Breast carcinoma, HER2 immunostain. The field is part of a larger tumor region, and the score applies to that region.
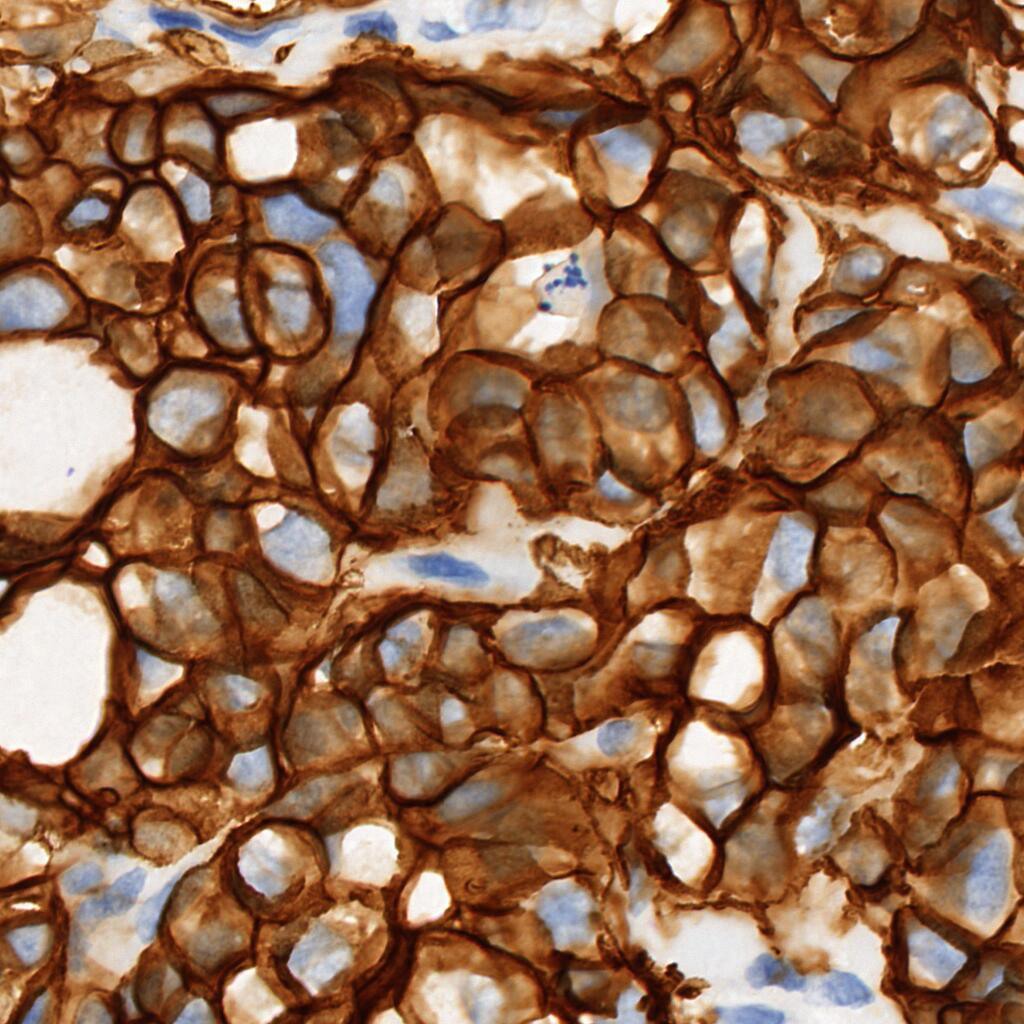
Region's HER2 IHC score: 3+
Interpretation: positive